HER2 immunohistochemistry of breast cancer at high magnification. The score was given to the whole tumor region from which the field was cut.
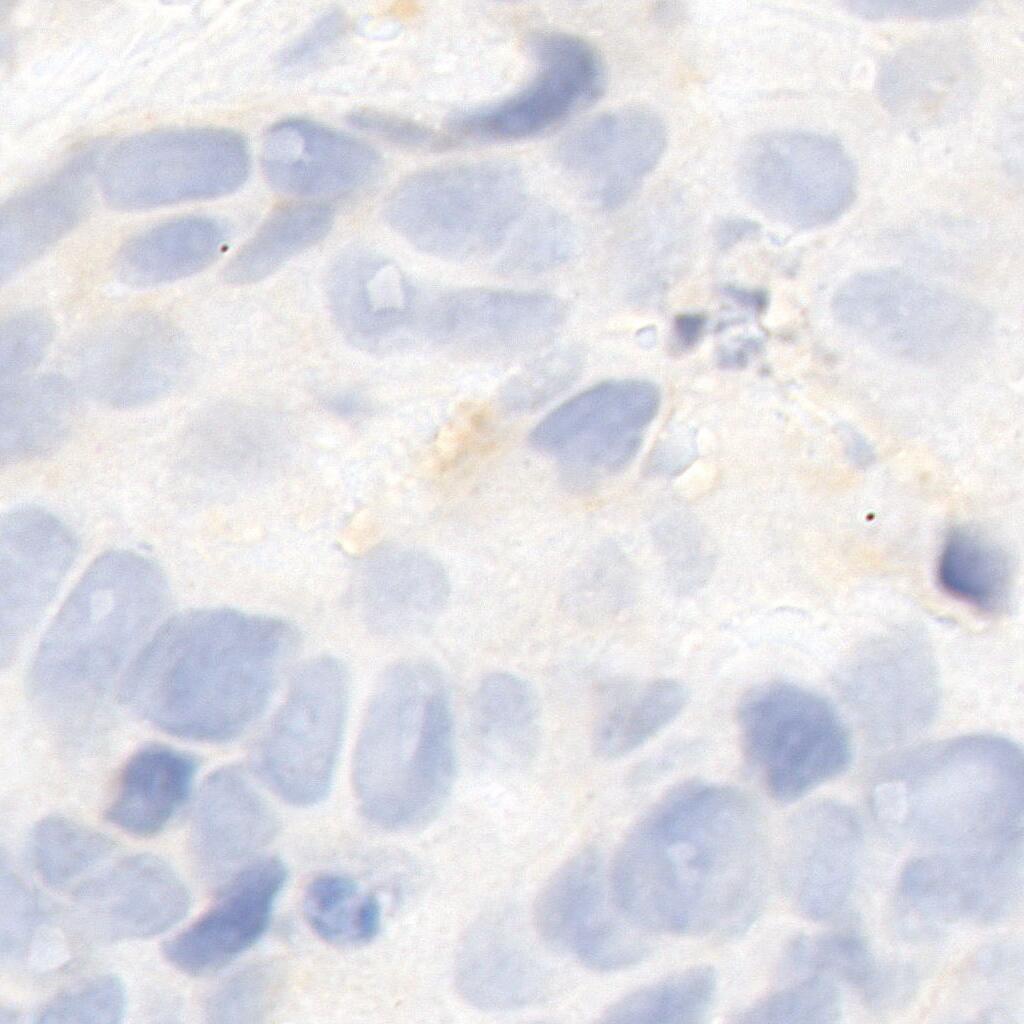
IHC score of the tumor region: 0, negative.